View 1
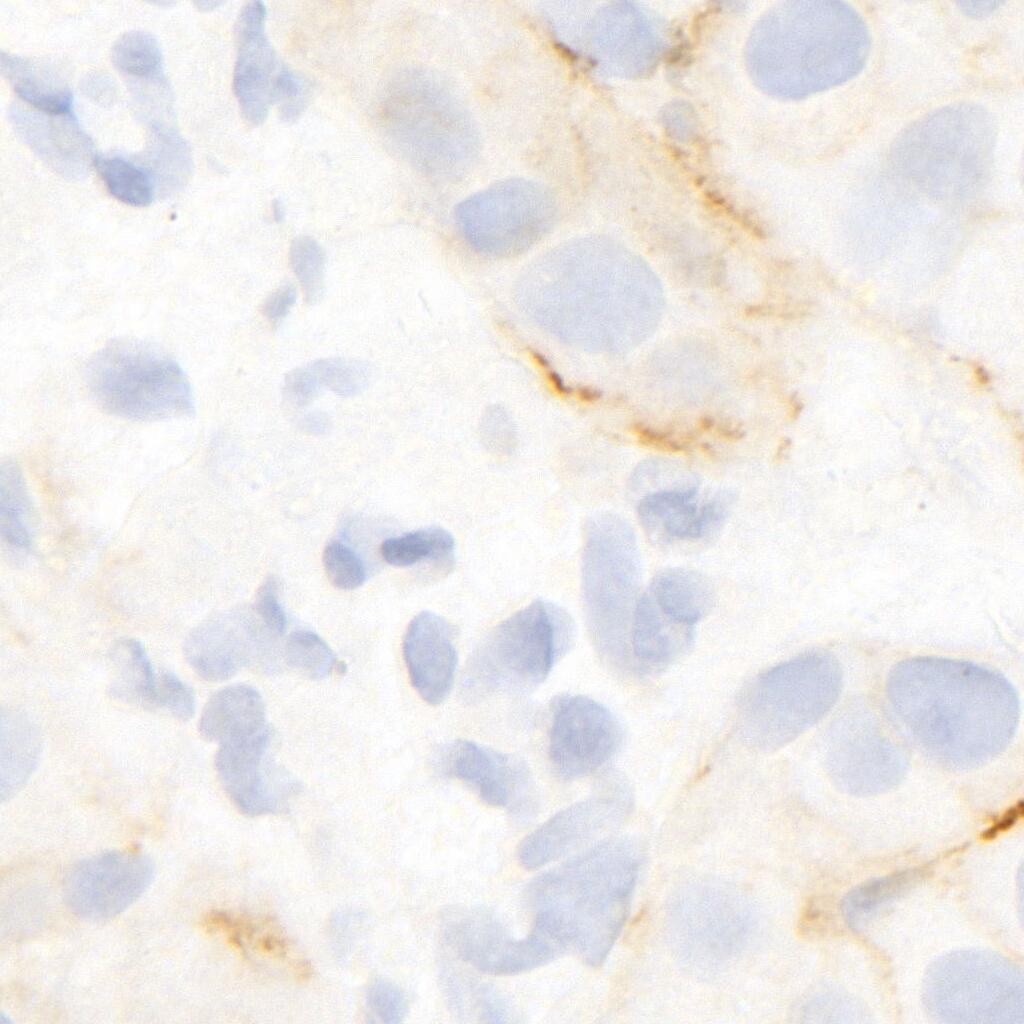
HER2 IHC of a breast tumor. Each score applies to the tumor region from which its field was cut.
The region is negative for HER2 by immunohistochemistry (score 1+).
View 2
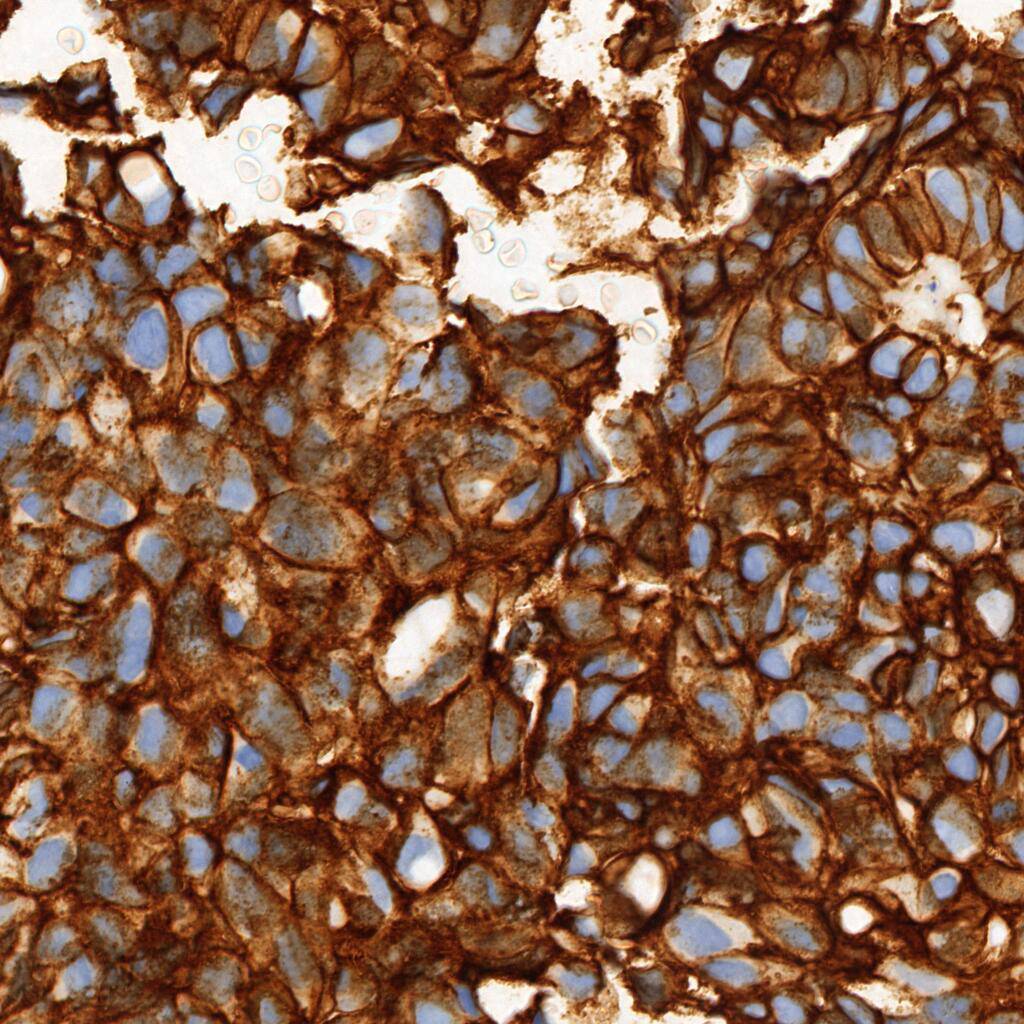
The region scores 3+, a score defined as strong, complete circumferential membrane staining in more than 10% of tumor cells. The result is positive.
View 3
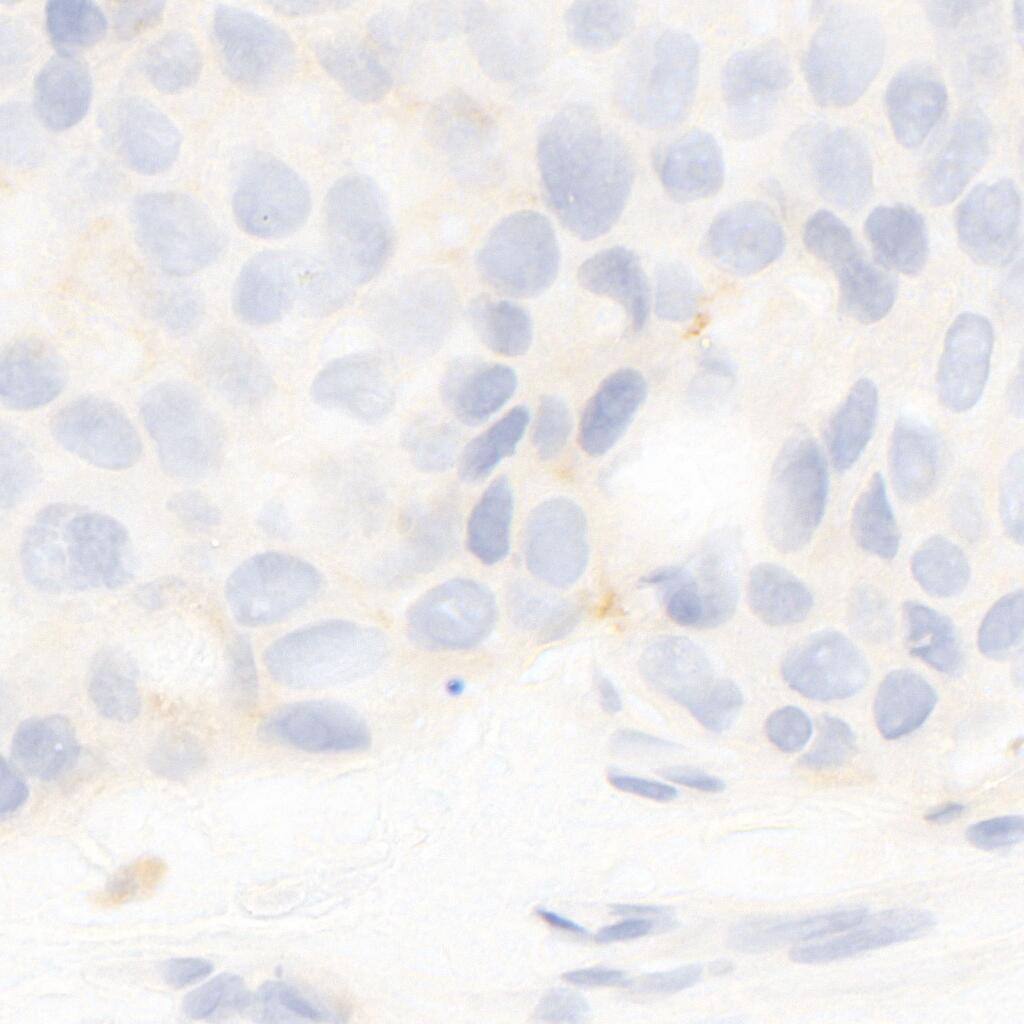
The region scores 0, which is negative.